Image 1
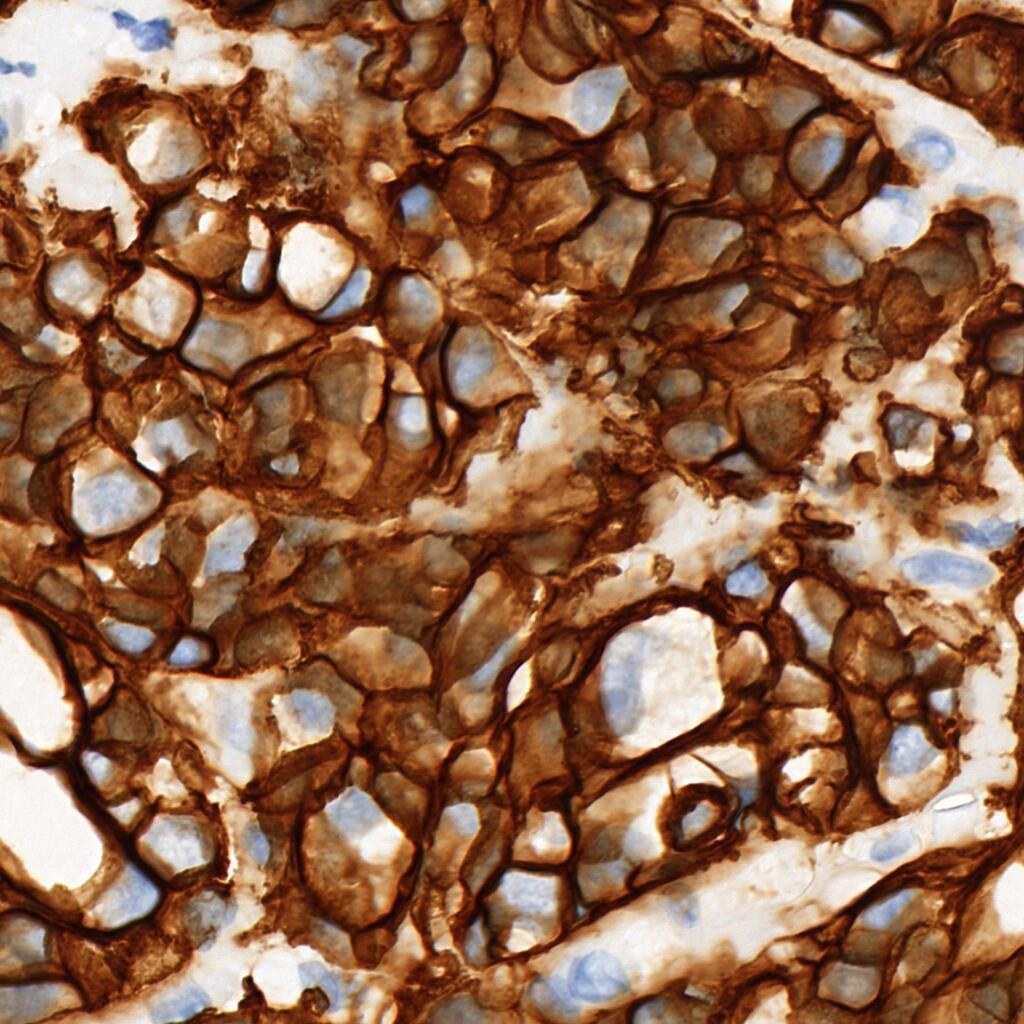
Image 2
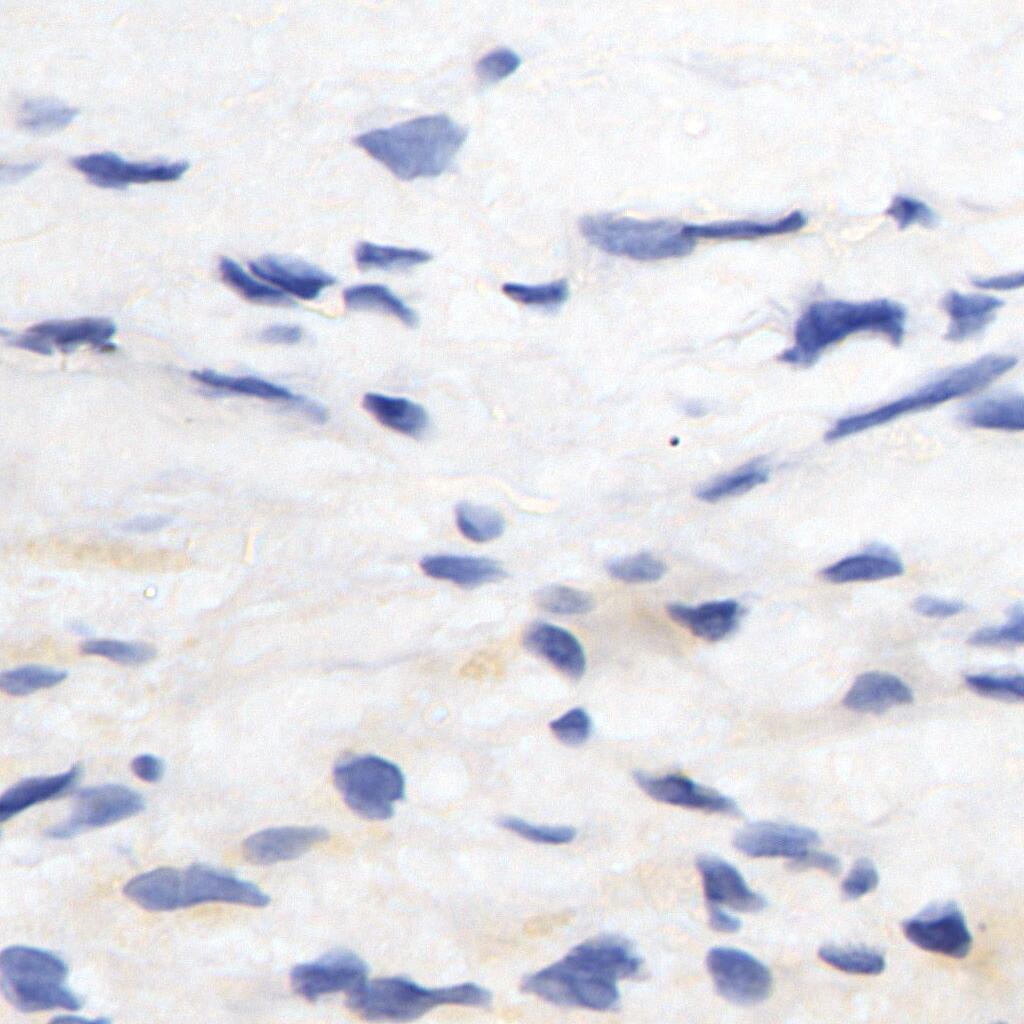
HER2 IHC of a breast tumor.
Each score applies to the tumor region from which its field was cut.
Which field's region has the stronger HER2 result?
The region of Image 1 (3+) scores higher than the region of Image 2 (0).
Image 1: positive.
Image 2: negative.